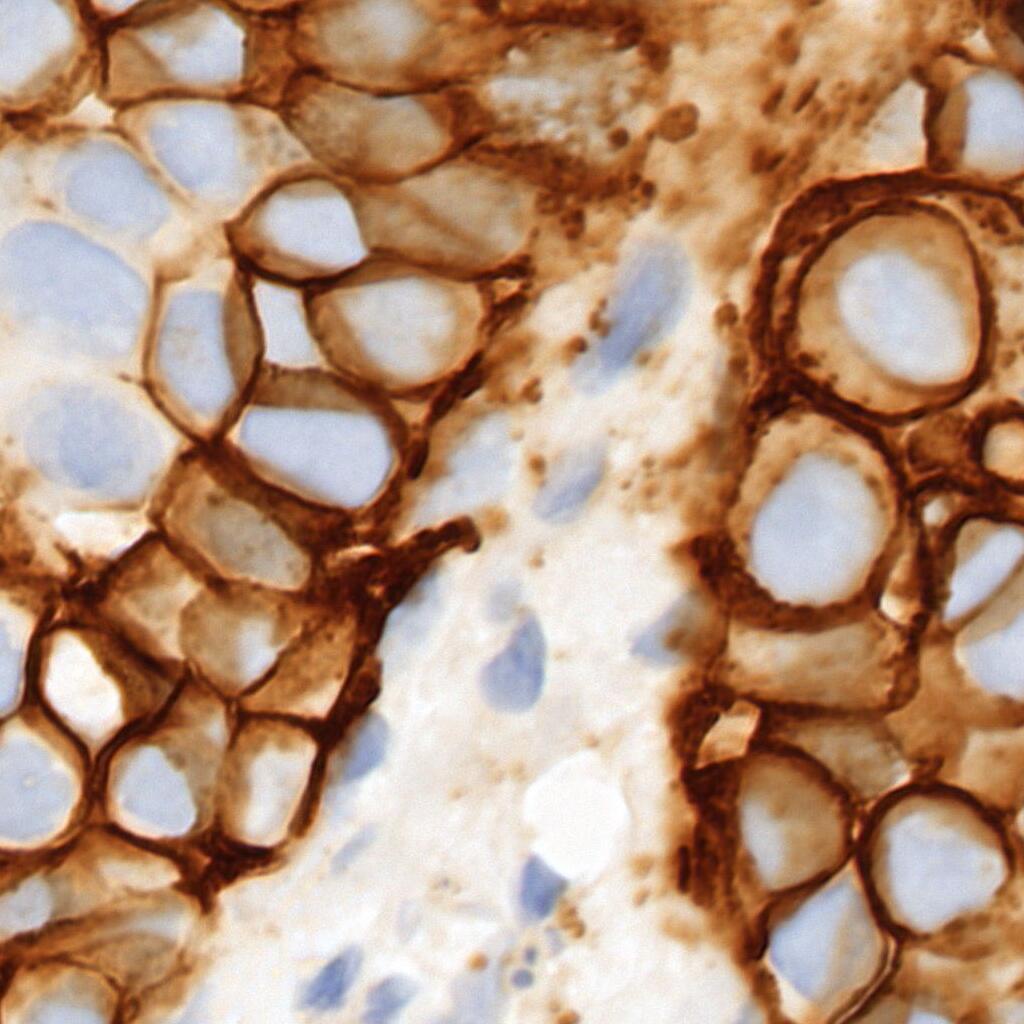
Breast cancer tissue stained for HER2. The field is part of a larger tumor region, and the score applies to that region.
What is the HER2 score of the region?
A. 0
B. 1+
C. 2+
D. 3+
D. 3+